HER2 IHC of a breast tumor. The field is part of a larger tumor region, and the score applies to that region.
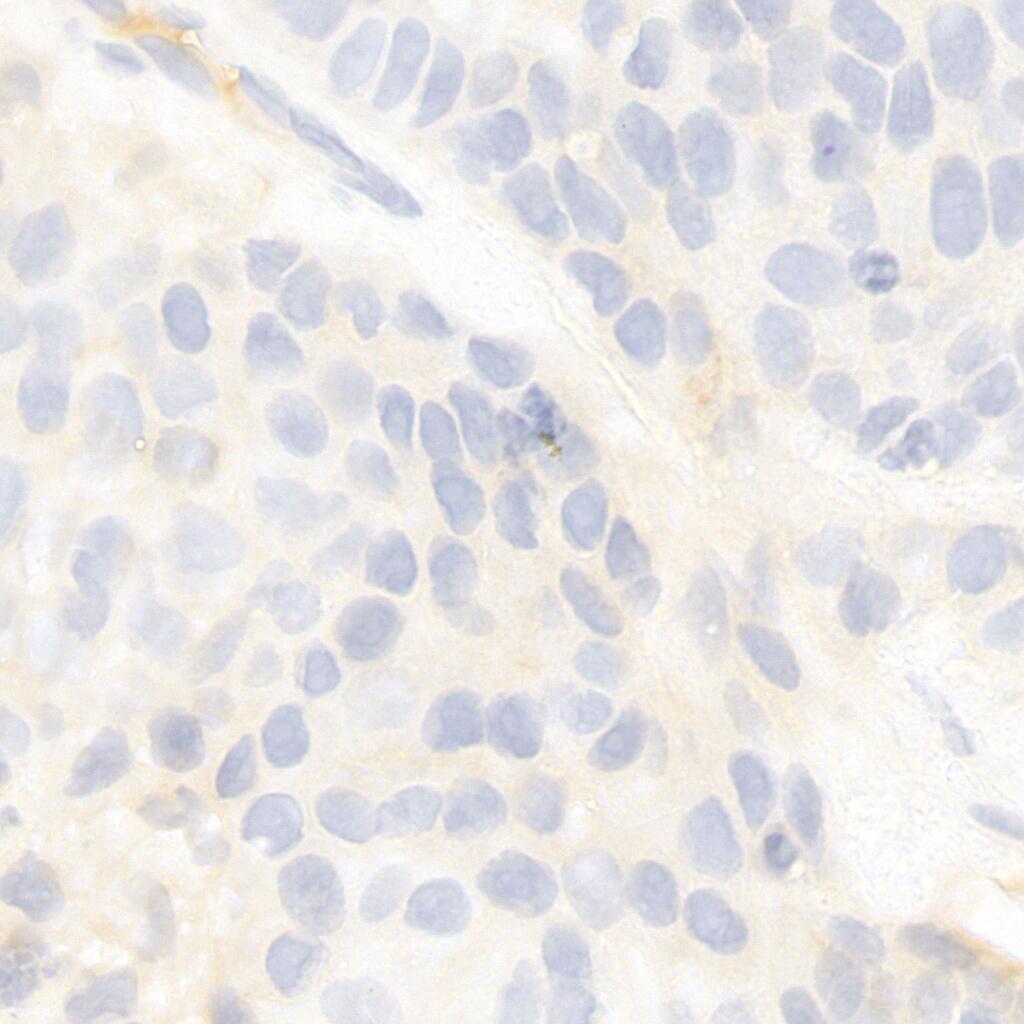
HER2 score of the region: 0
Interpretation: negative